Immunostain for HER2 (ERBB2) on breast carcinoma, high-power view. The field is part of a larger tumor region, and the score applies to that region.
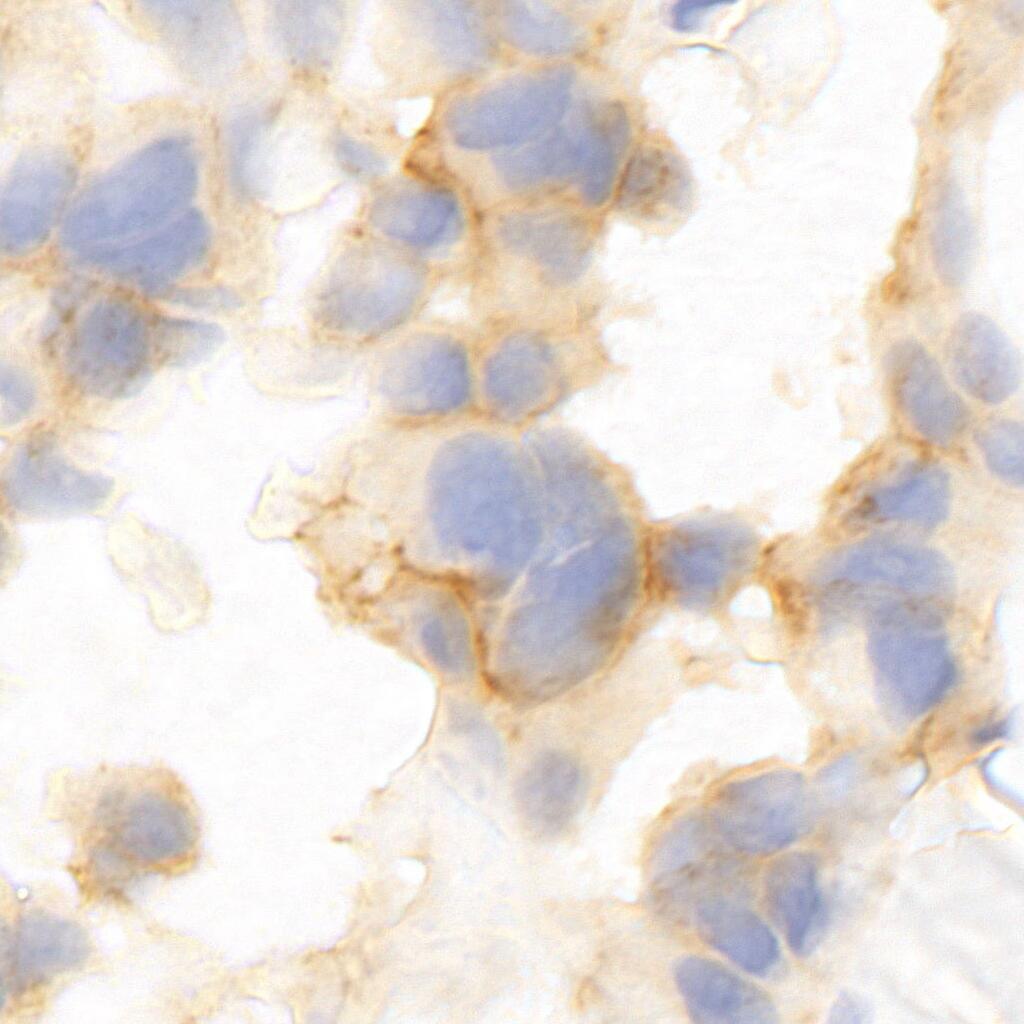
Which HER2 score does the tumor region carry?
Region's HER2 IHC score: 1+ (negative).